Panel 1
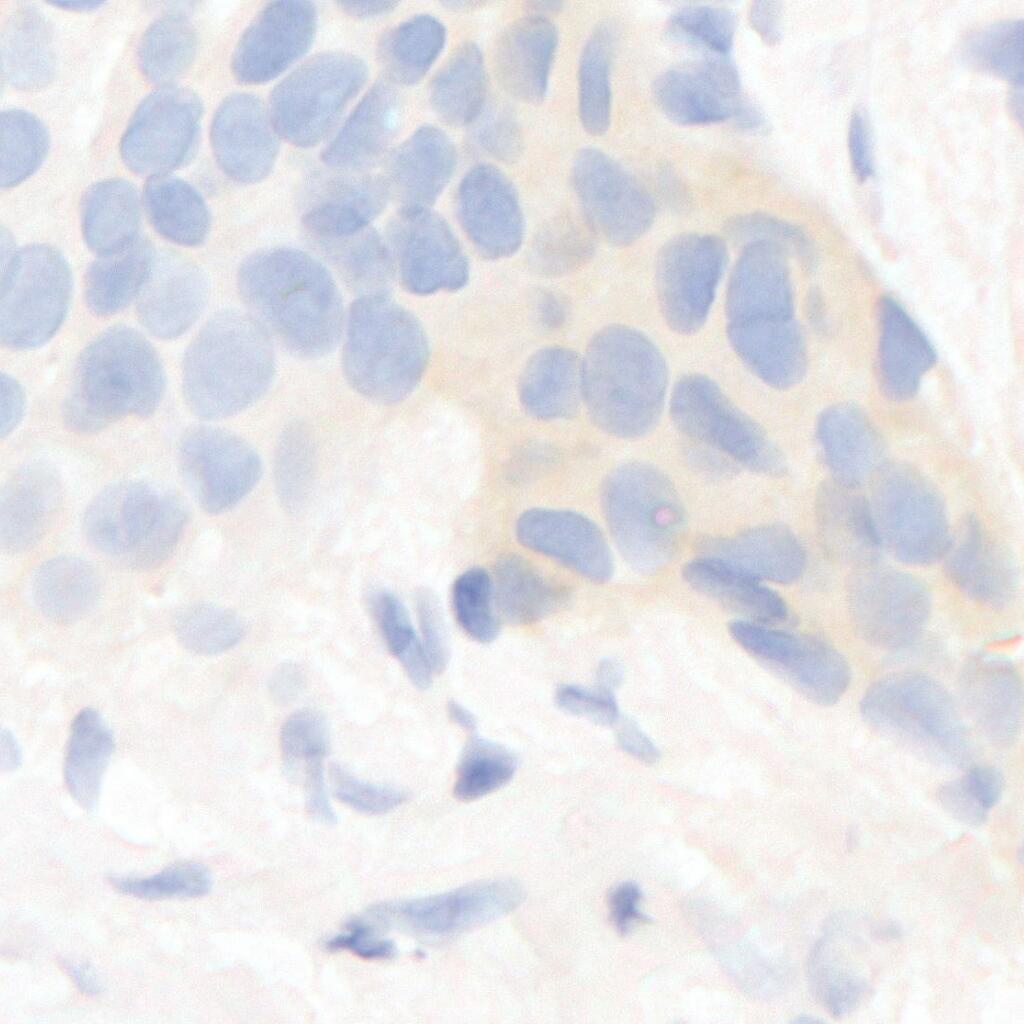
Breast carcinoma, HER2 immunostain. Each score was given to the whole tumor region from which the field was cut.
The region scores 0, which is negative.
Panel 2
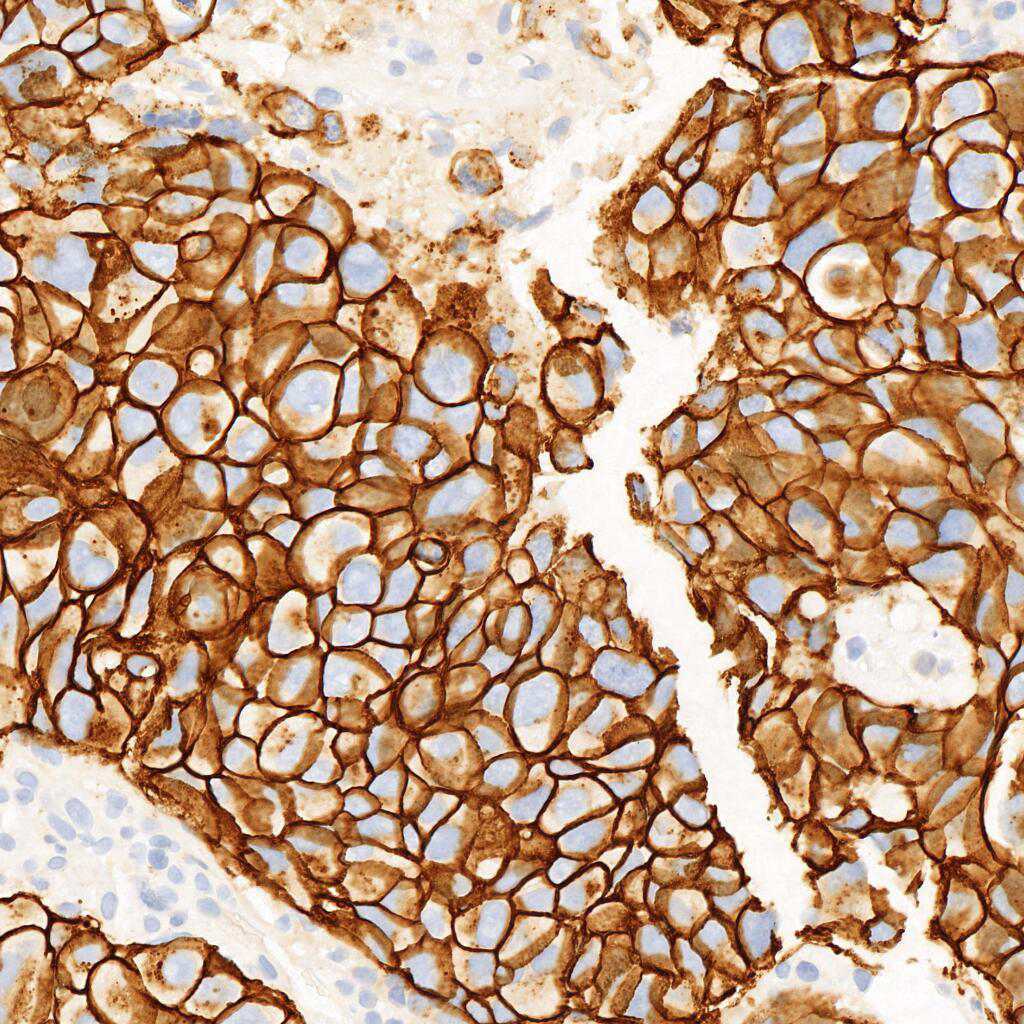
The region is positive for HER2 by immunohistochemistry (score 3+).
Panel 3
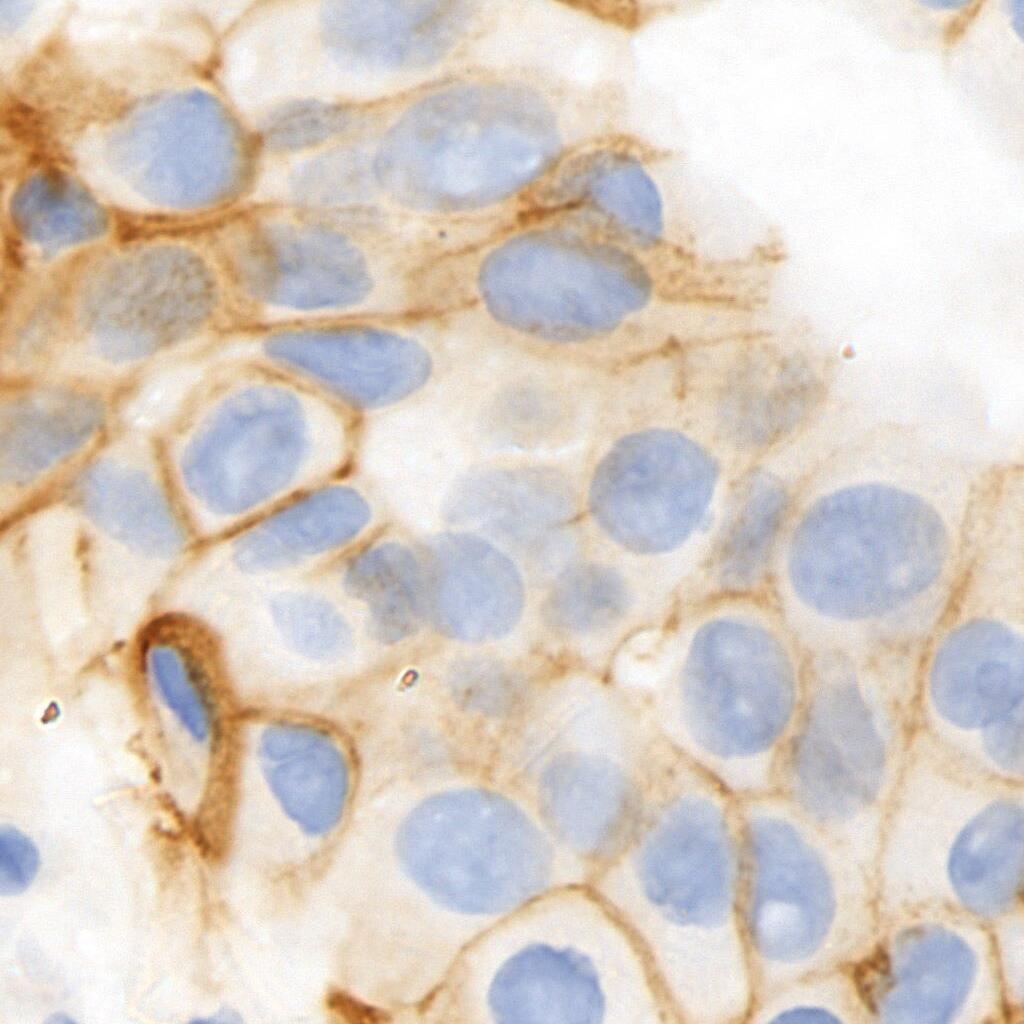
The region scores 2+, which is equivocal.
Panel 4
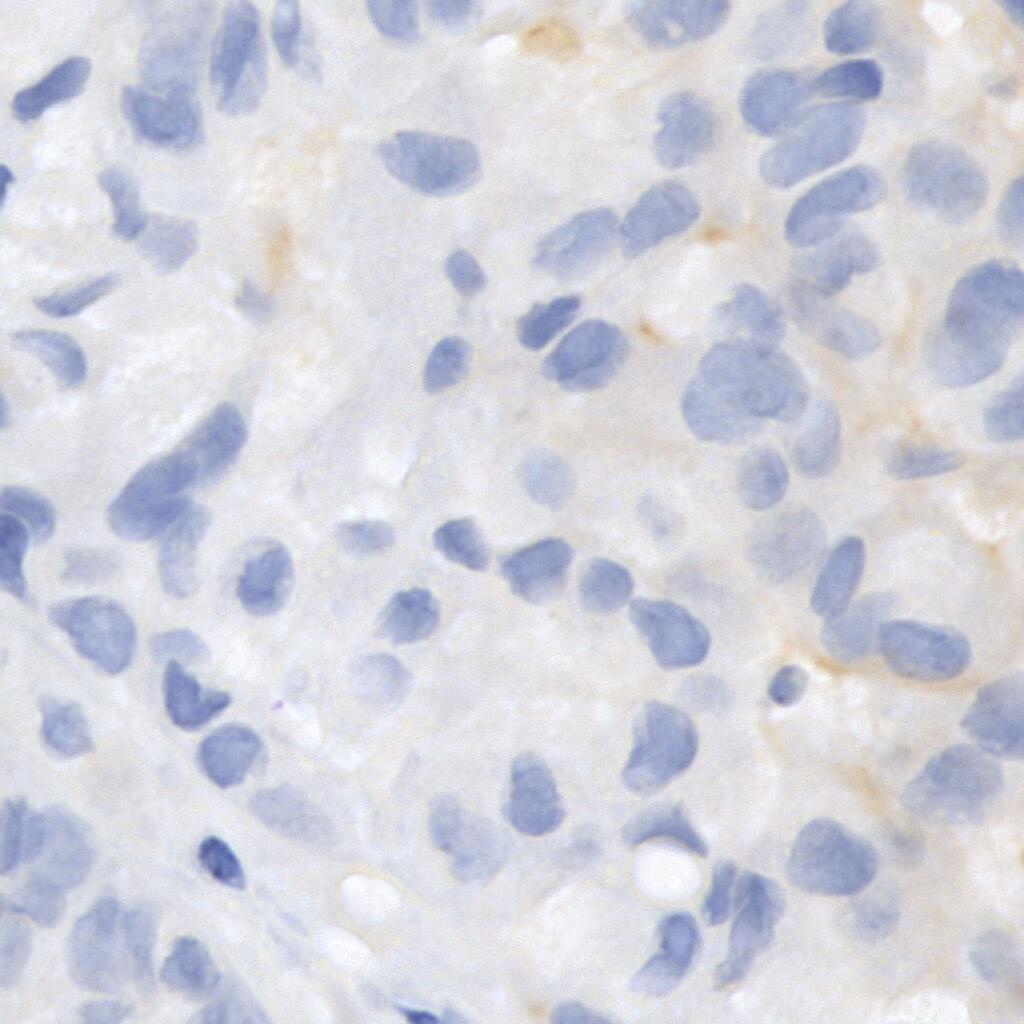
The region is negative for HER2 by immunohistochemistry (score 0).